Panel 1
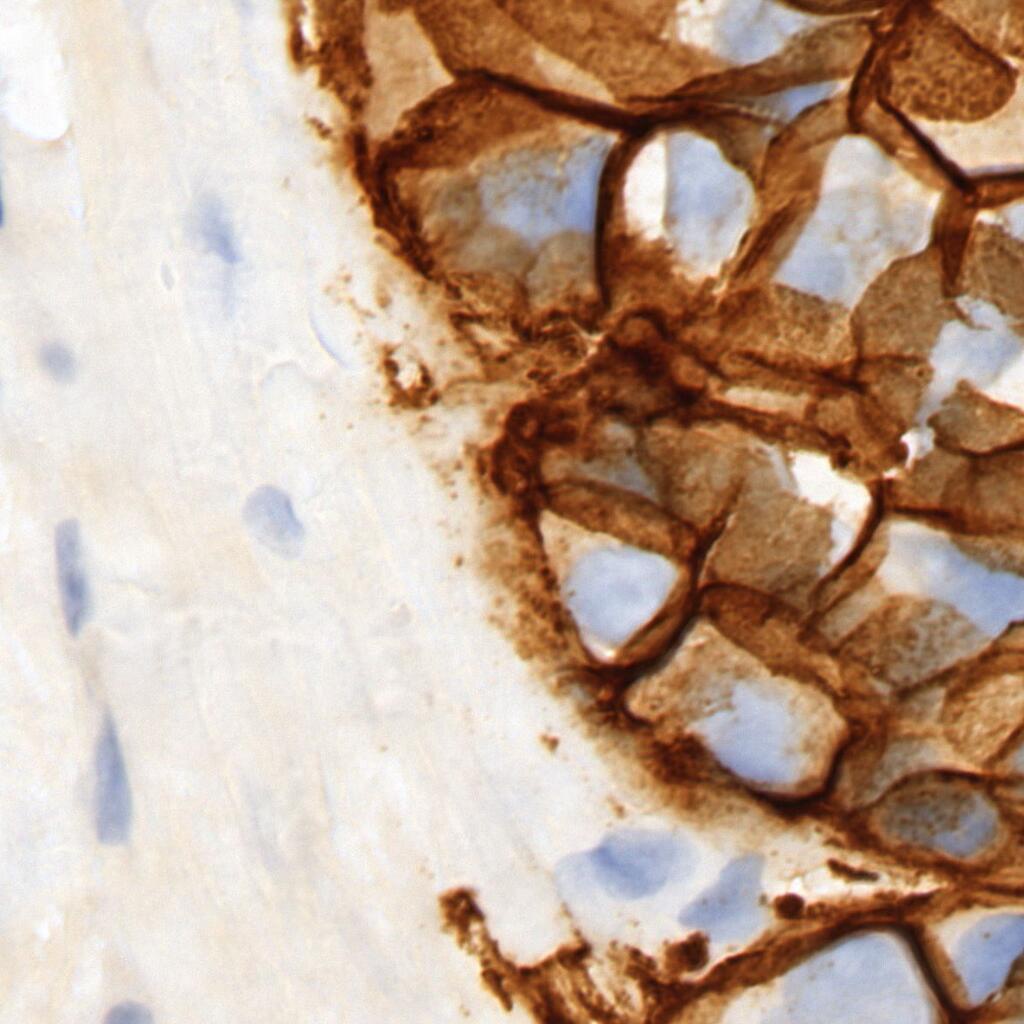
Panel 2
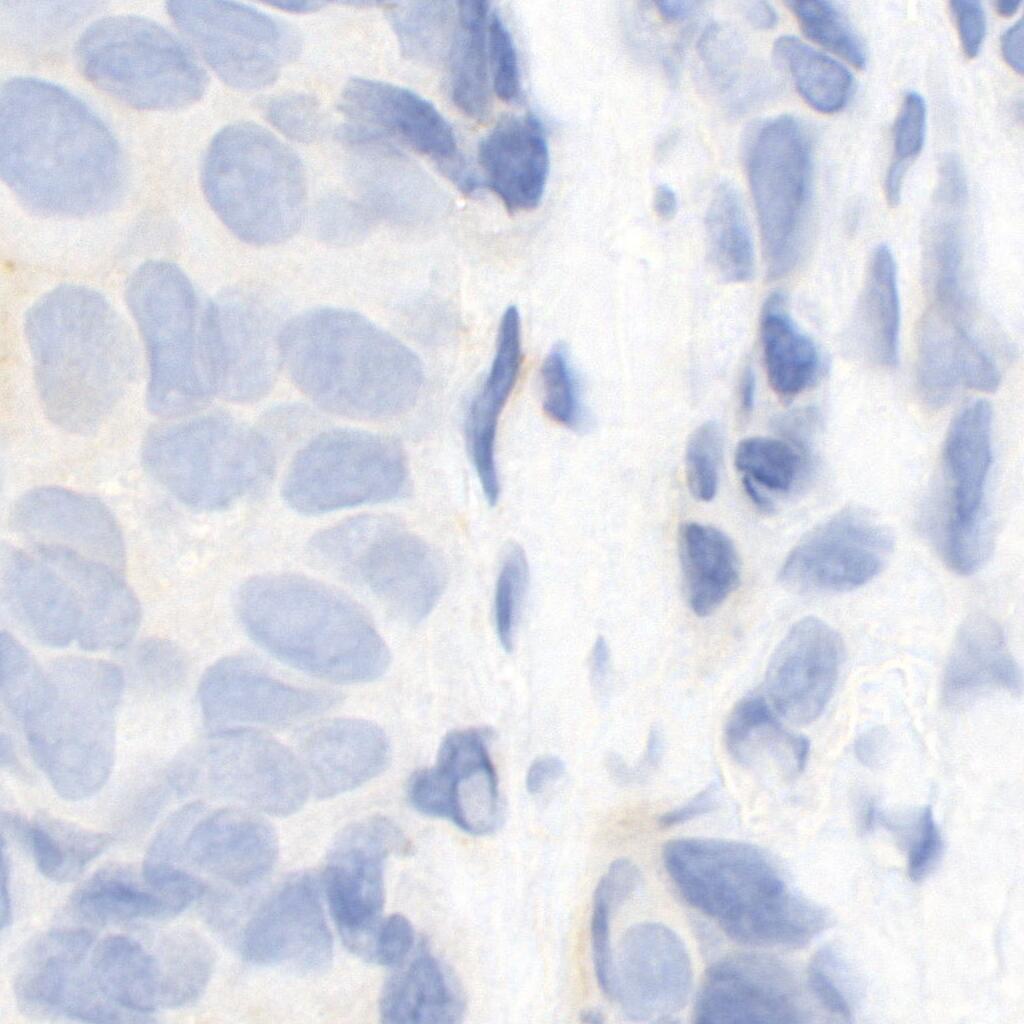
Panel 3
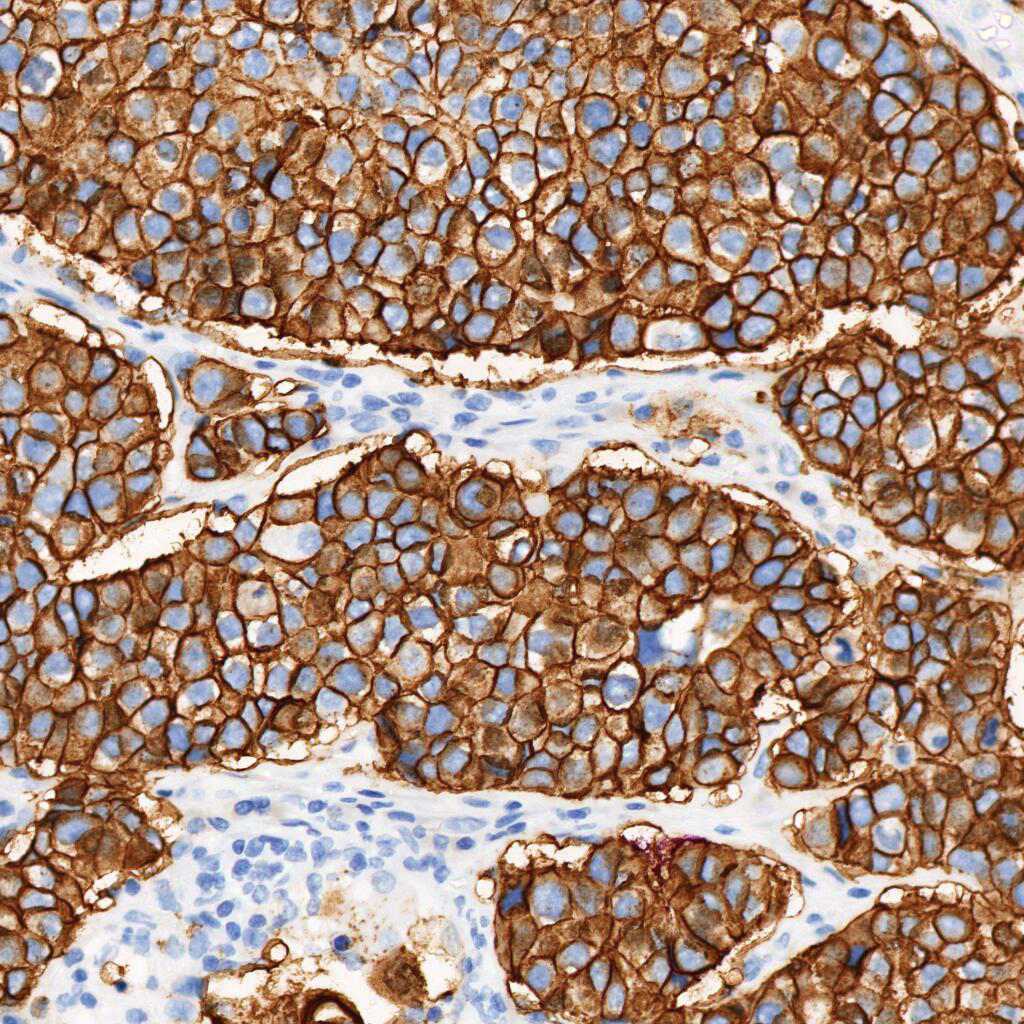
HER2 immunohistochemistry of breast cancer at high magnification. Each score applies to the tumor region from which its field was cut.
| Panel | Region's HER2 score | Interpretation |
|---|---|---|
| 1 | 3+ | positive |
| 2 | 0 | negative |
| 3 | 3+ | positive |